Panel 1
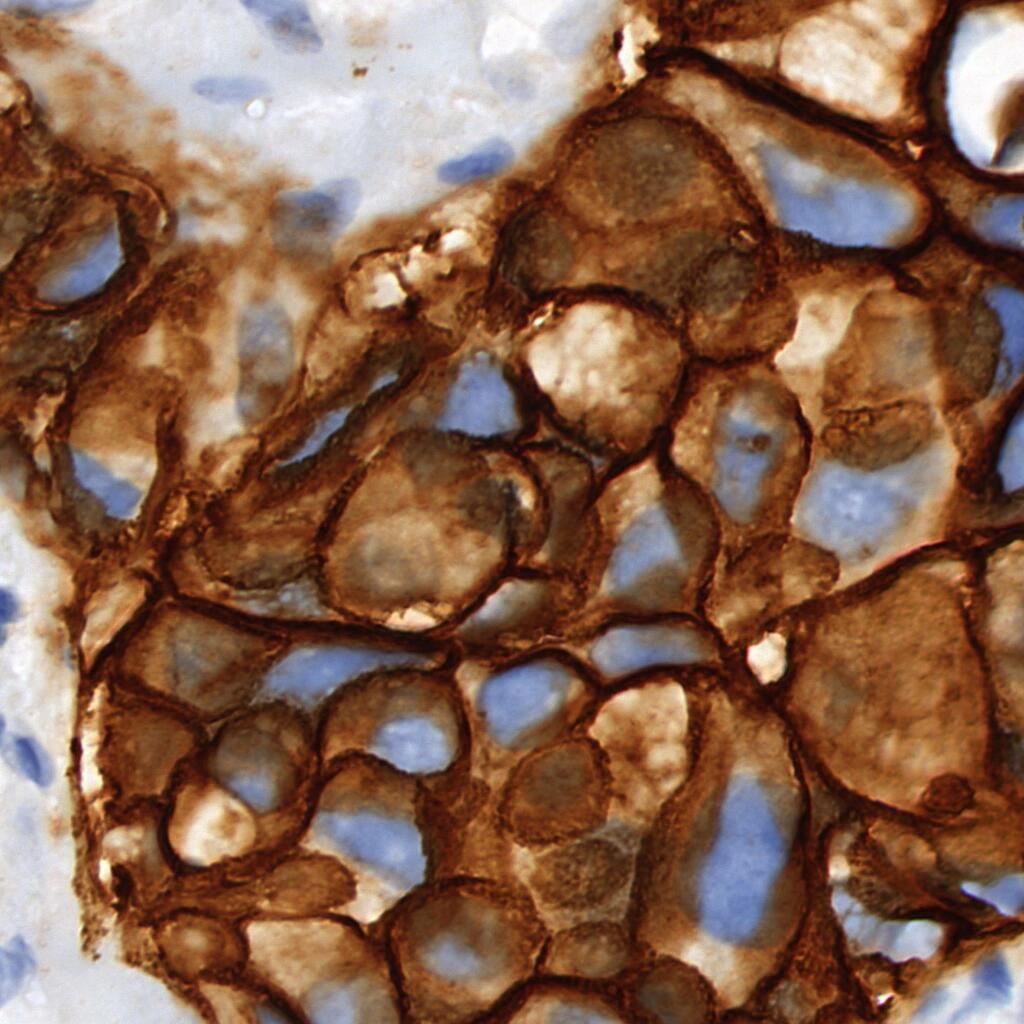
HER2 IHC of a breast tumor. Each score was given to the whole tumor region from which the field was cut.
{"region_her2_ihc_score": "3+", "interpretation": "positive"}
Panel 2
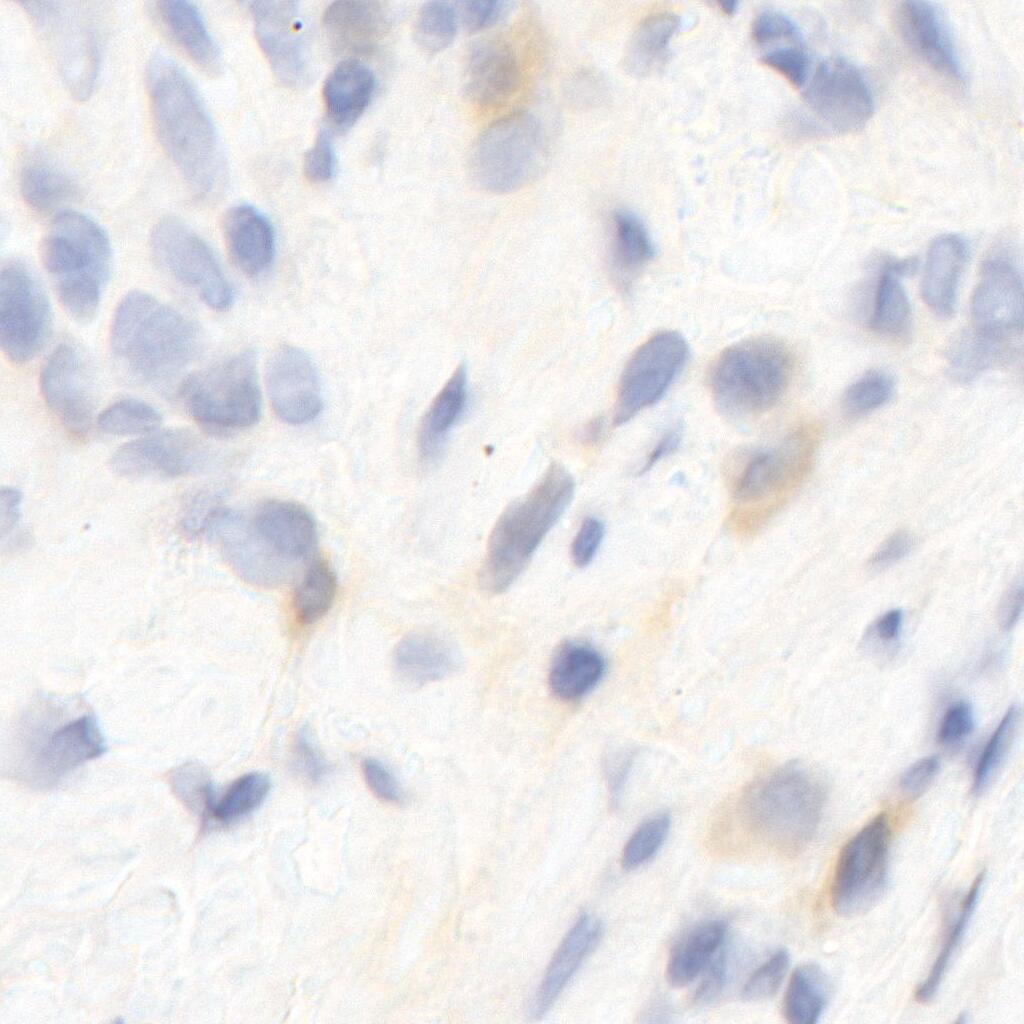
{"region_her2_ihc_score": "0", "interpretation": "negative"}